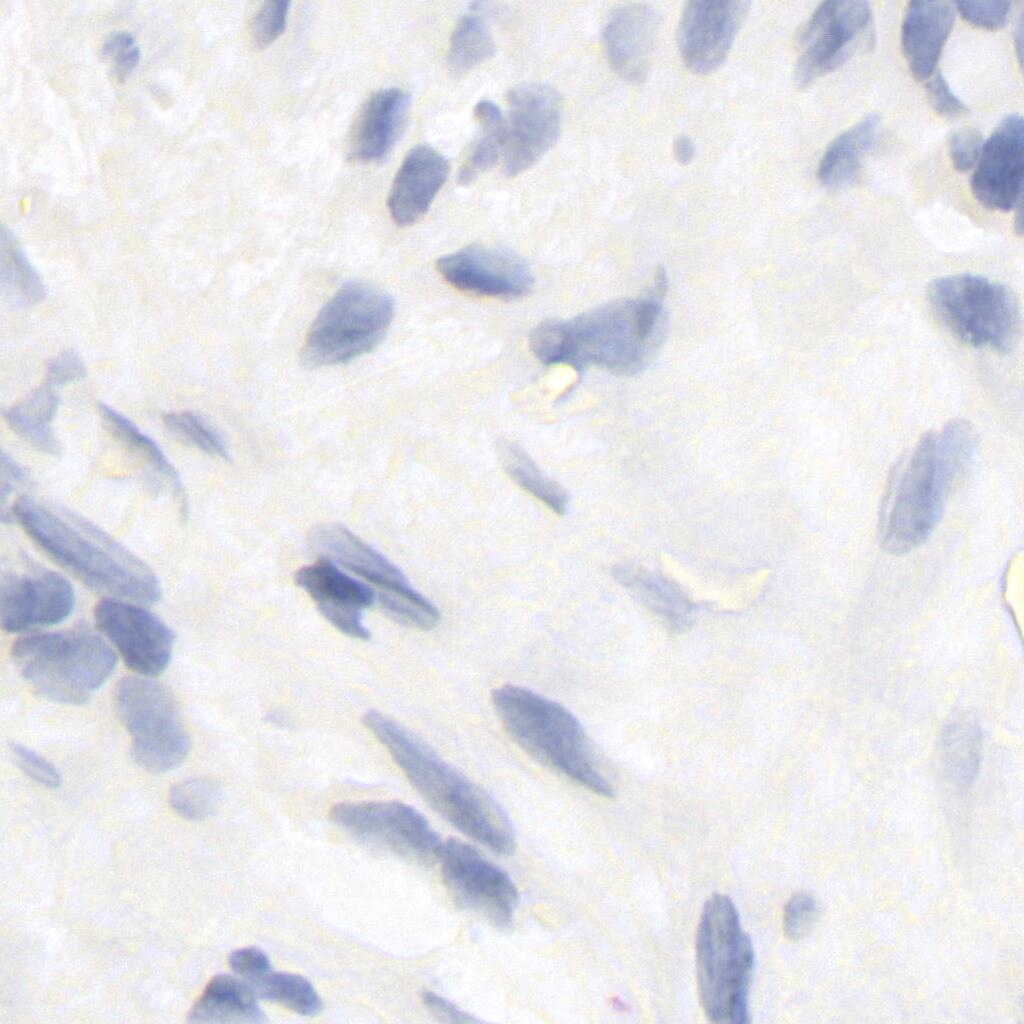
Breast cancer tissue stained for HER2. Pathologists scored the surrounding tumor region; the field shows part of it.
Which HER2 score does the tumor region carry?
IHC score of the tumor region: 0, negative.